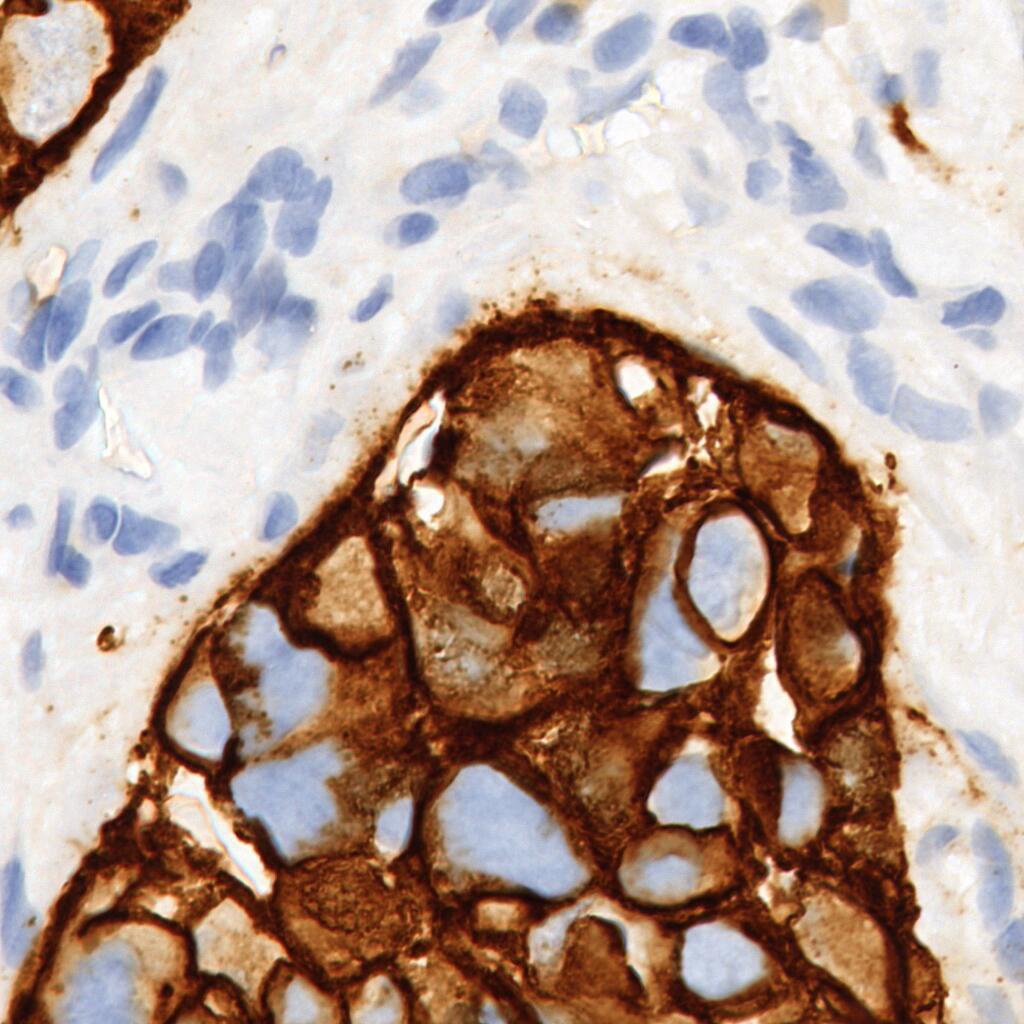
Breast carcinoma, HER2 immunostain.
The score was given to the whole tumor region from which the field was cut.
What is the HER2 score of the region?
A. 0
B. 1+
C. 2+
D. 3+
D. 3+